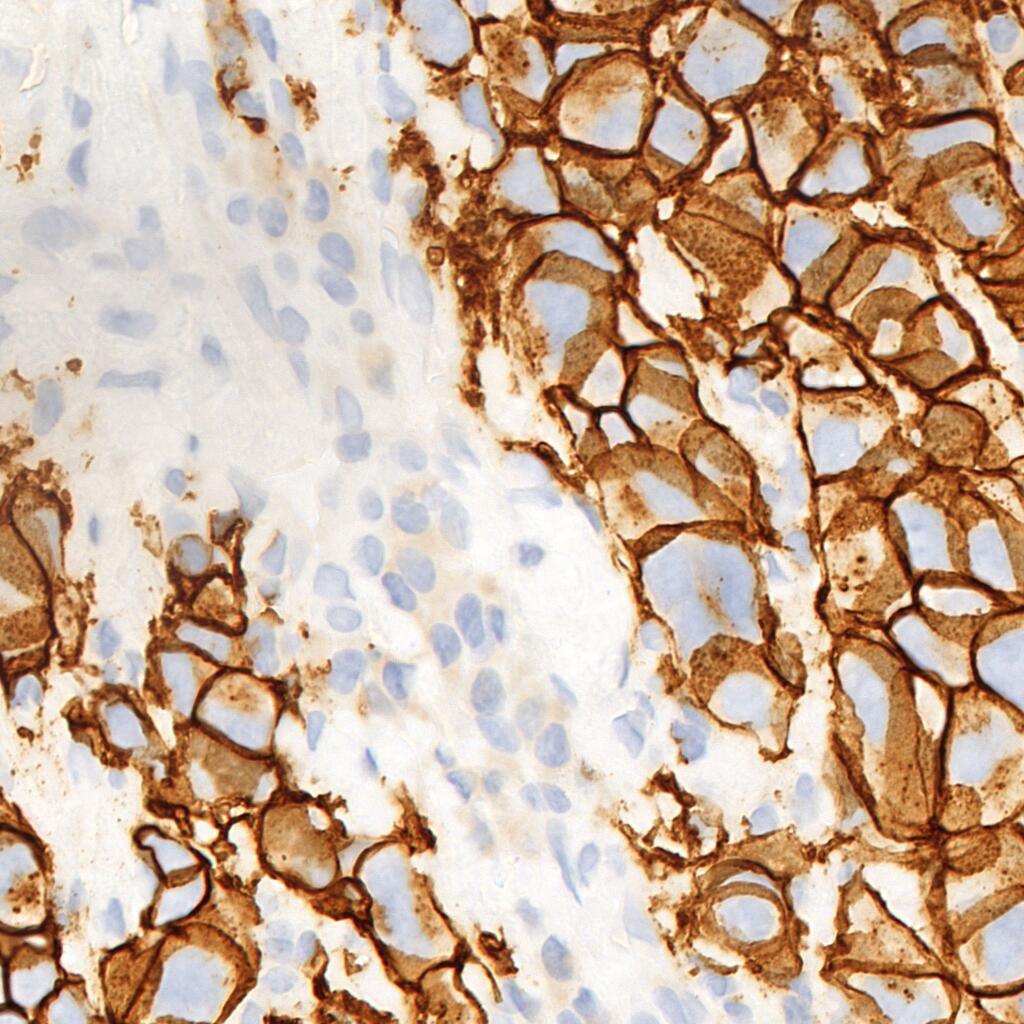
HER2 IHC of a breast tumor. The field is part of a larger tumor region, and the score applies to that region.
Region's HER2 IHC score: 3+
Interpretation: positive